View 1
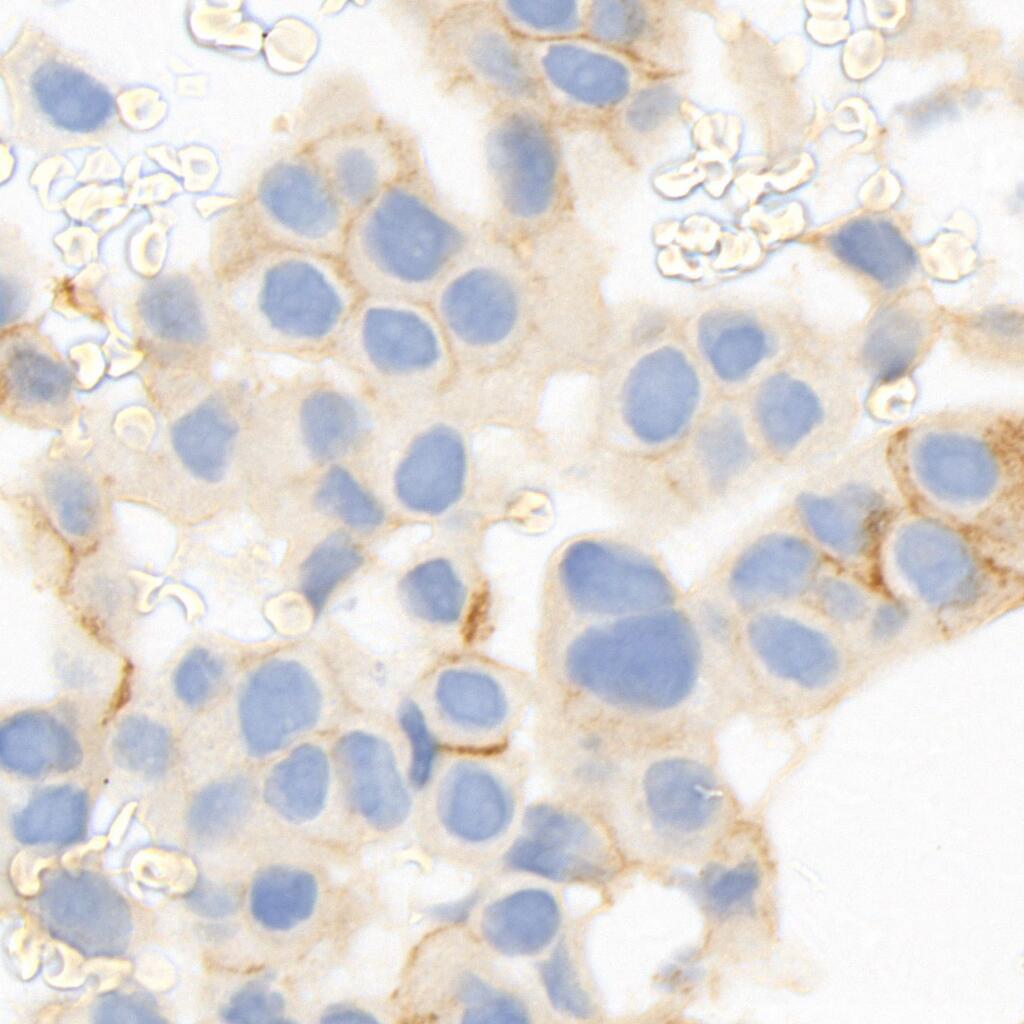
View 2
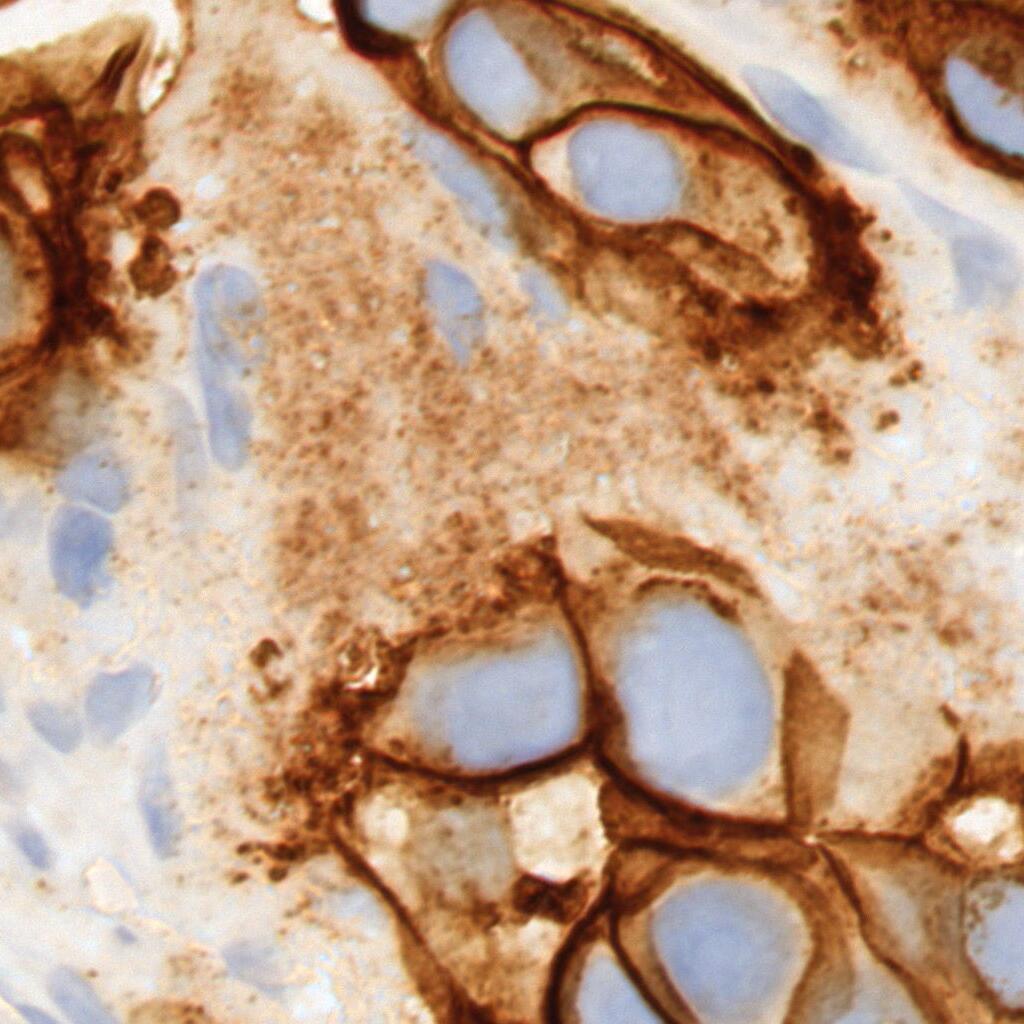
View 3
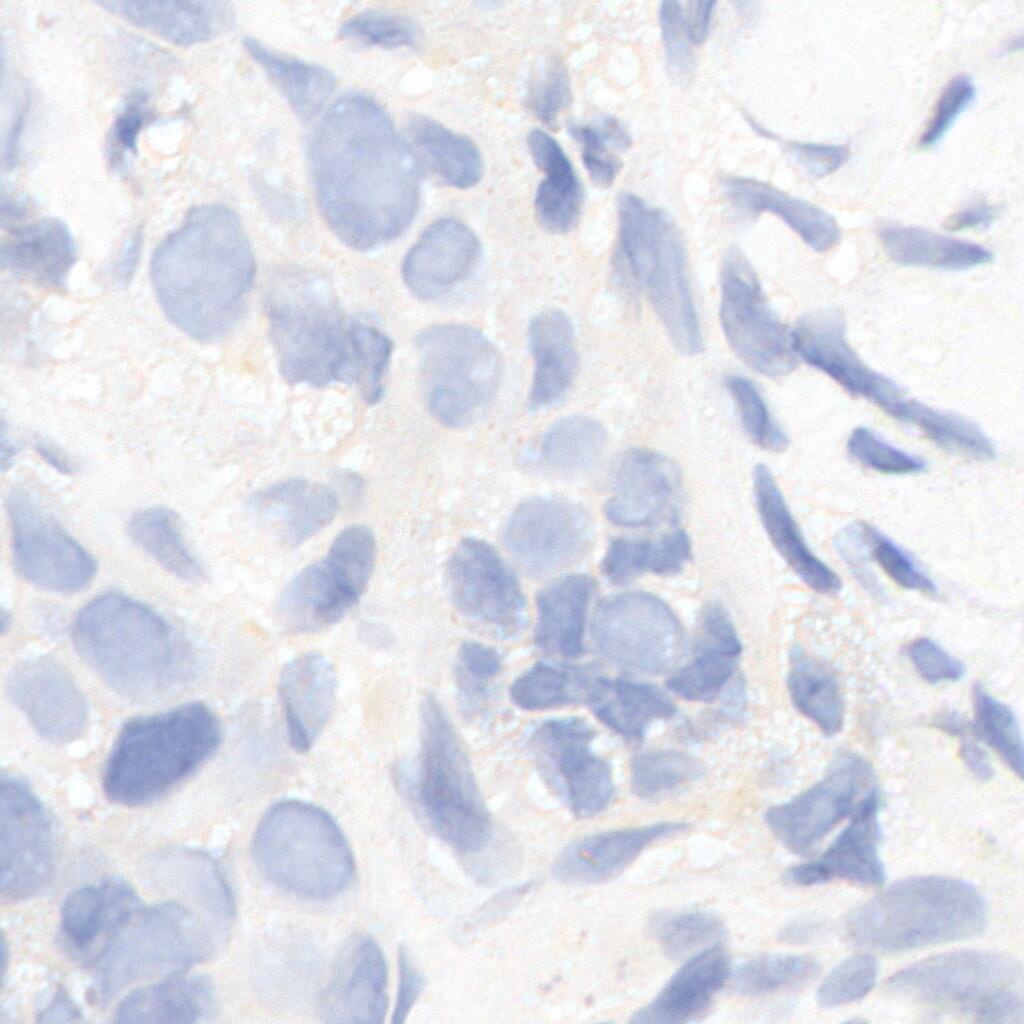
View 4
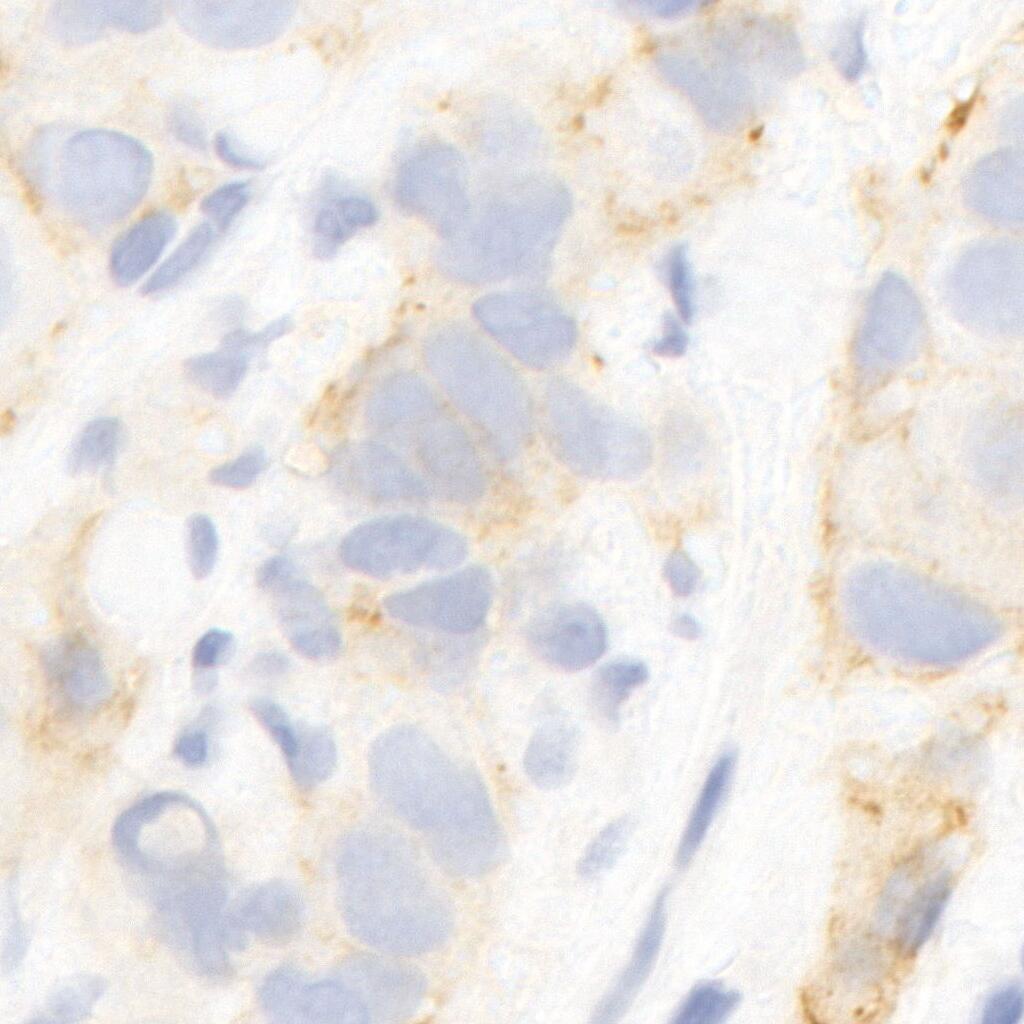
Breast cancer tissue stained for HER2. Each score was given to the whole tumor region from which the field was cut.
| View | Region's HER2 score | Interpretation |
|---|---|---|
| 1 | 1+ | negative |
| 2 | 3+ | positive |
| 3 | 0 | negative |
| 4 | 1+ | negative |